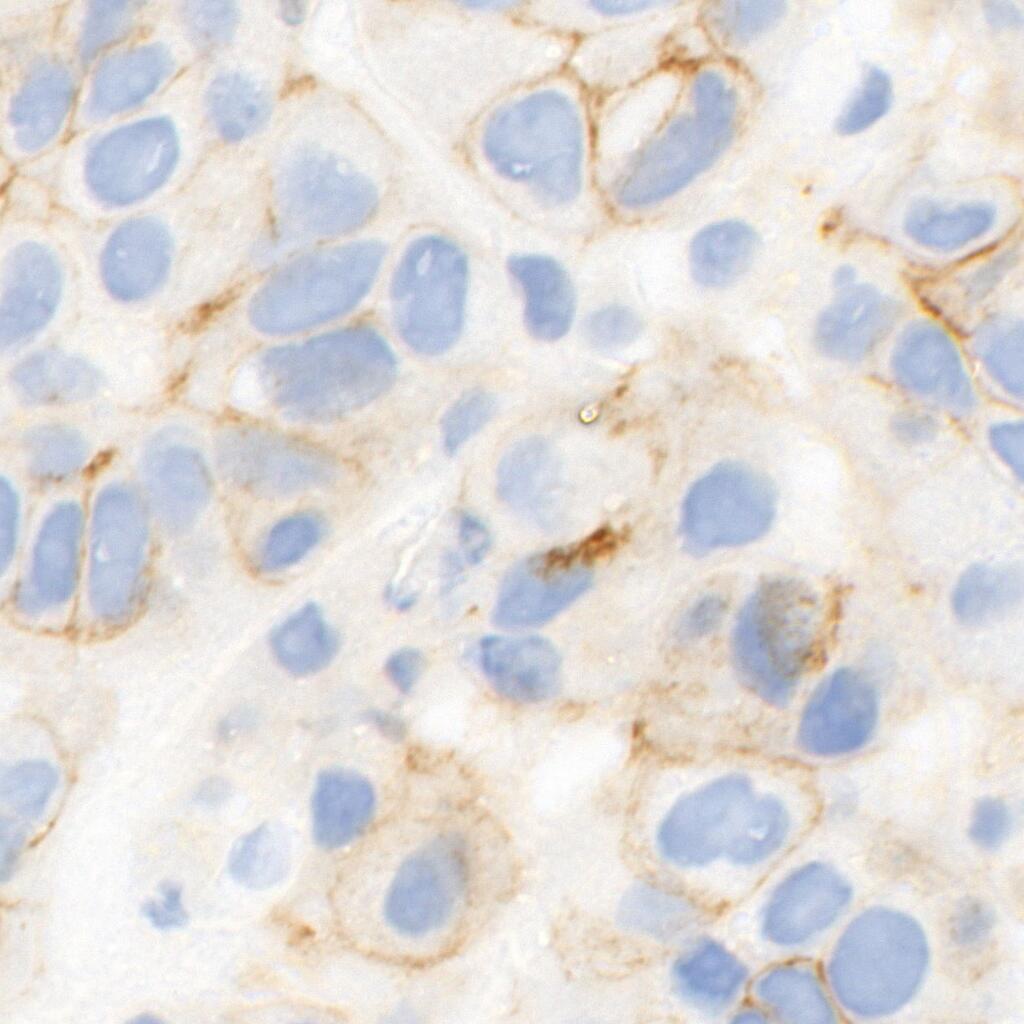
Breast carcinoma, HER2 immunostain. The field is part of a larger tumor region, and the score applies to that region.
The region scores 1+, which is negative.